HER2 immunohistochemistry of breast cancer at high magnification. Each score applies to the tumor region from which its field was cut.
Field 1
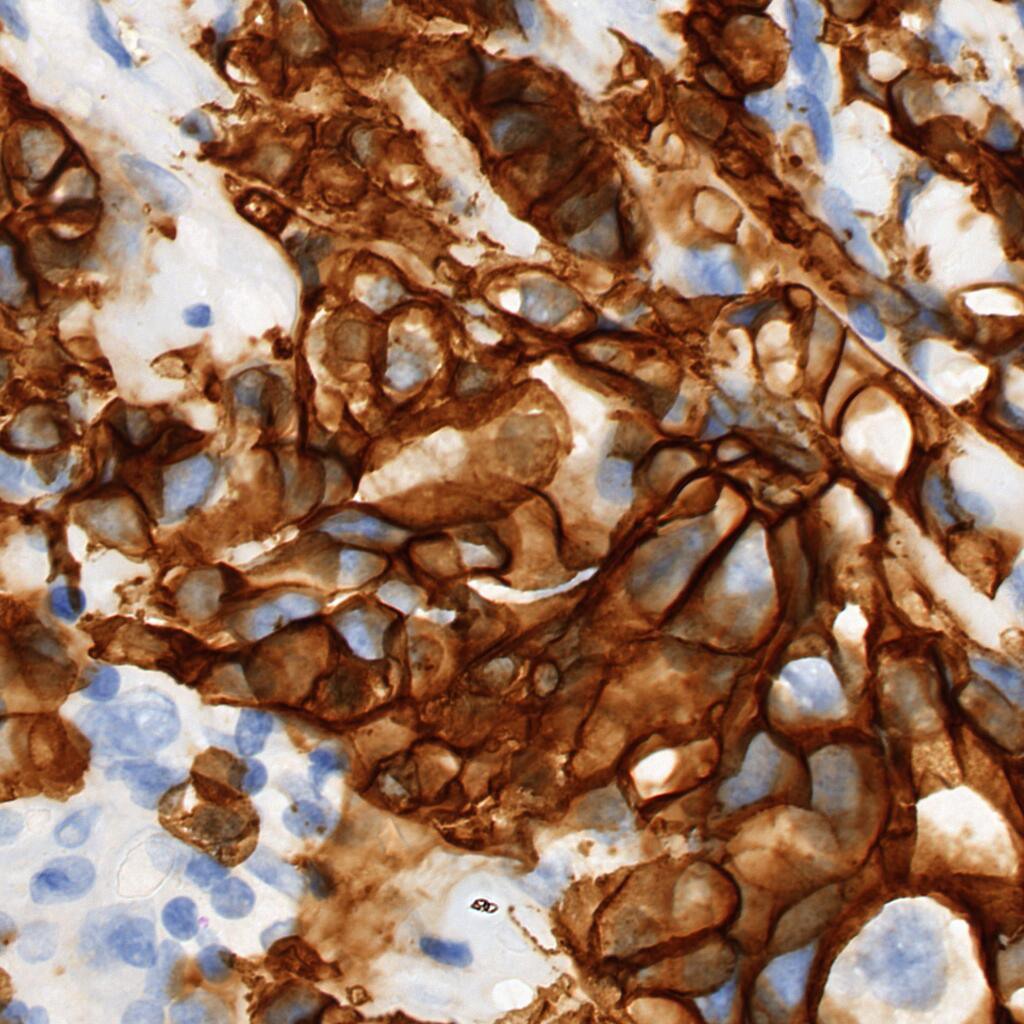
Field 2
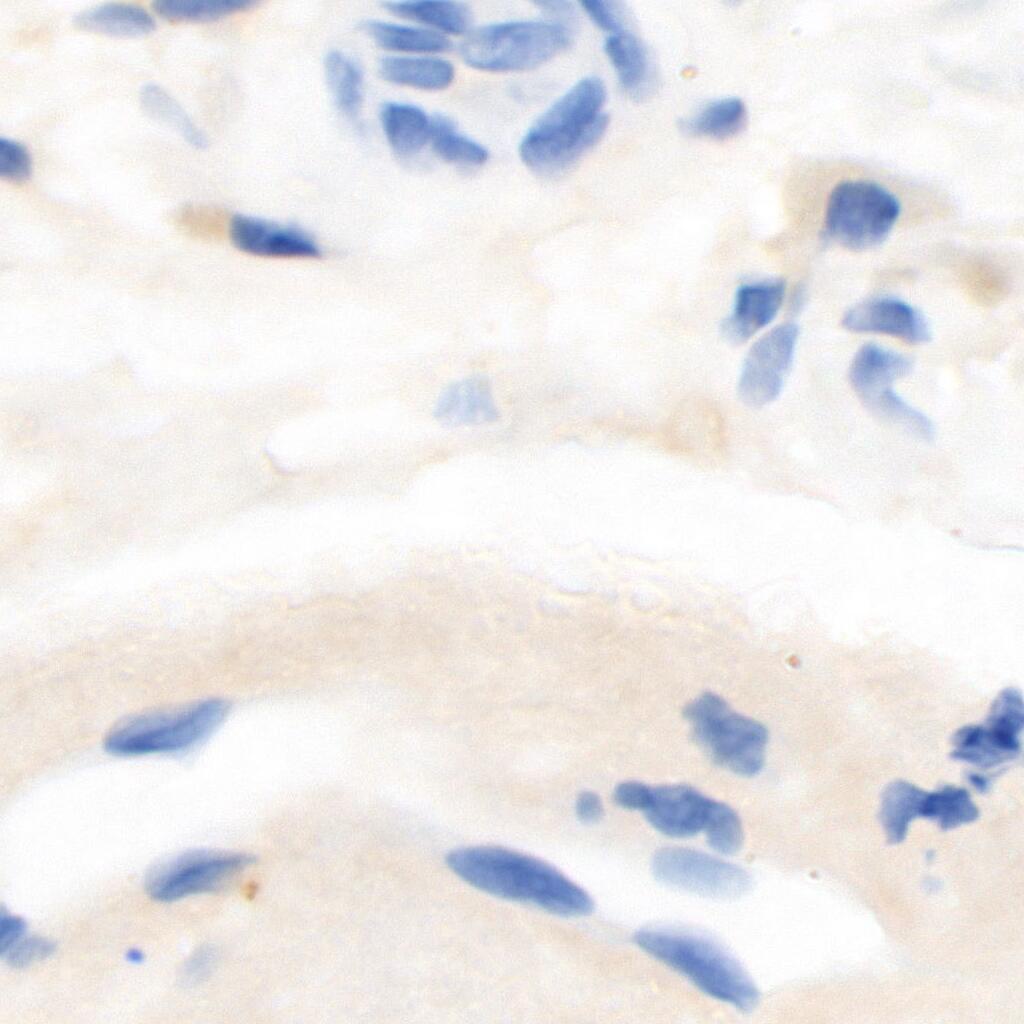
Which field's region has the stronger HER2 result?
The region of Field 1 (3+) scores higher than the region of Field 2 (0).
Field 1: positive.
Field 2: negative.